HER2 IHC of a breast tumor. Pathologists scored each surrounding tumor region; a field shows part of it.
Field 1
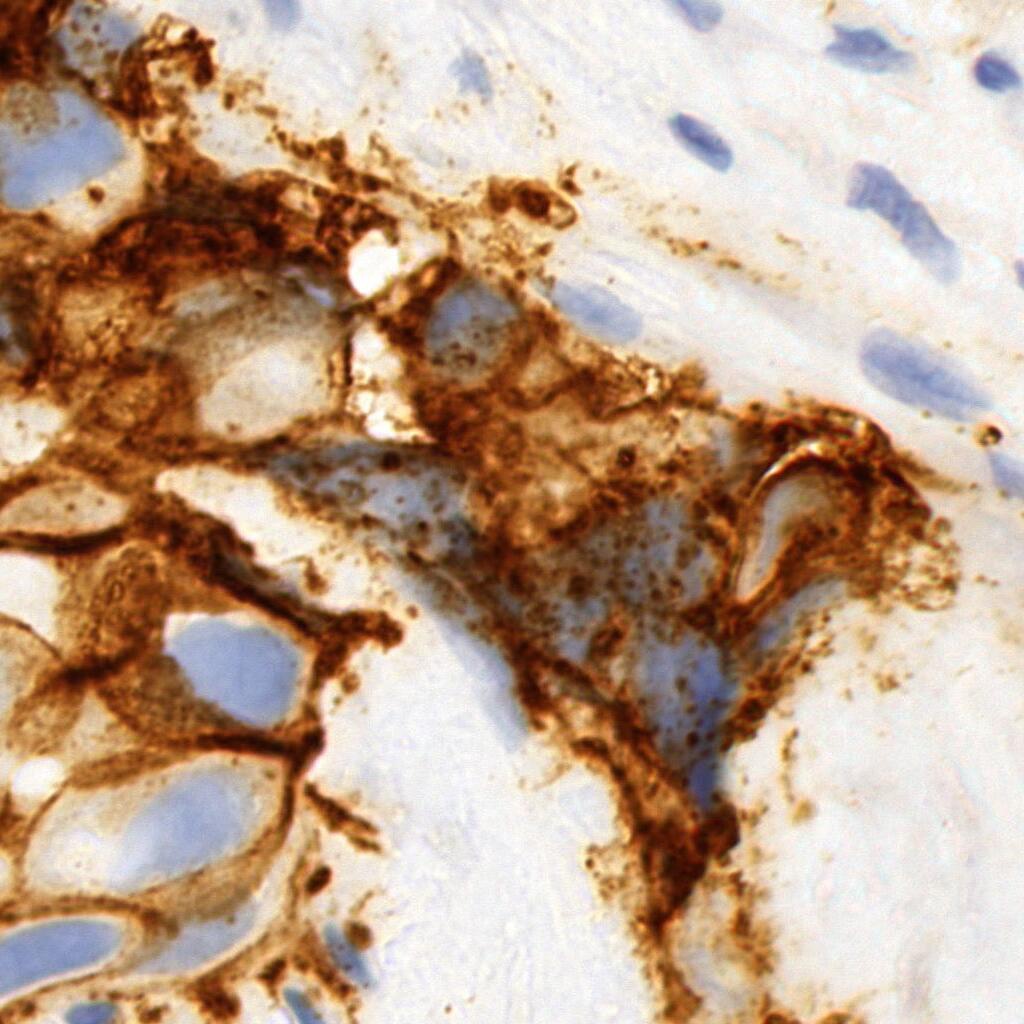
HER2 score of the region: 3+ (positive).
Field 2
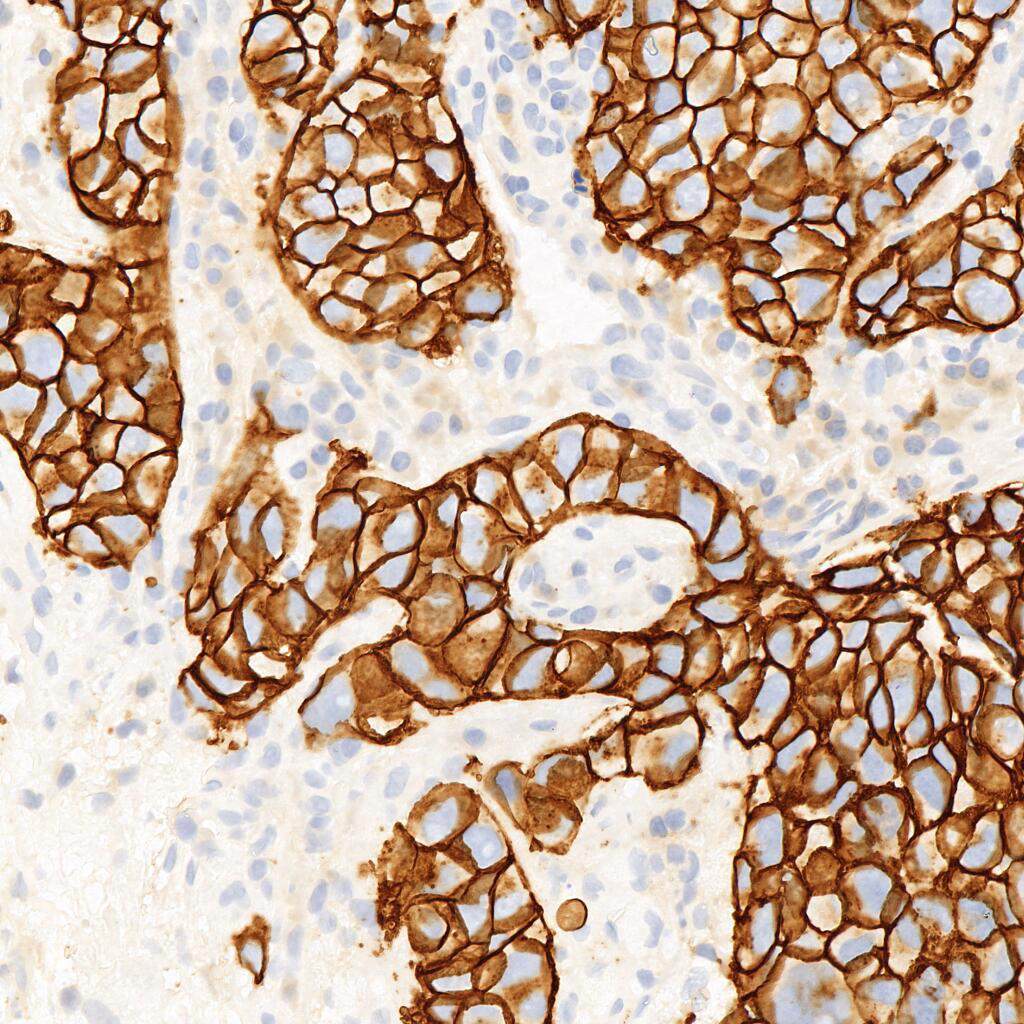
HER2 score of the region: 3+, positive.